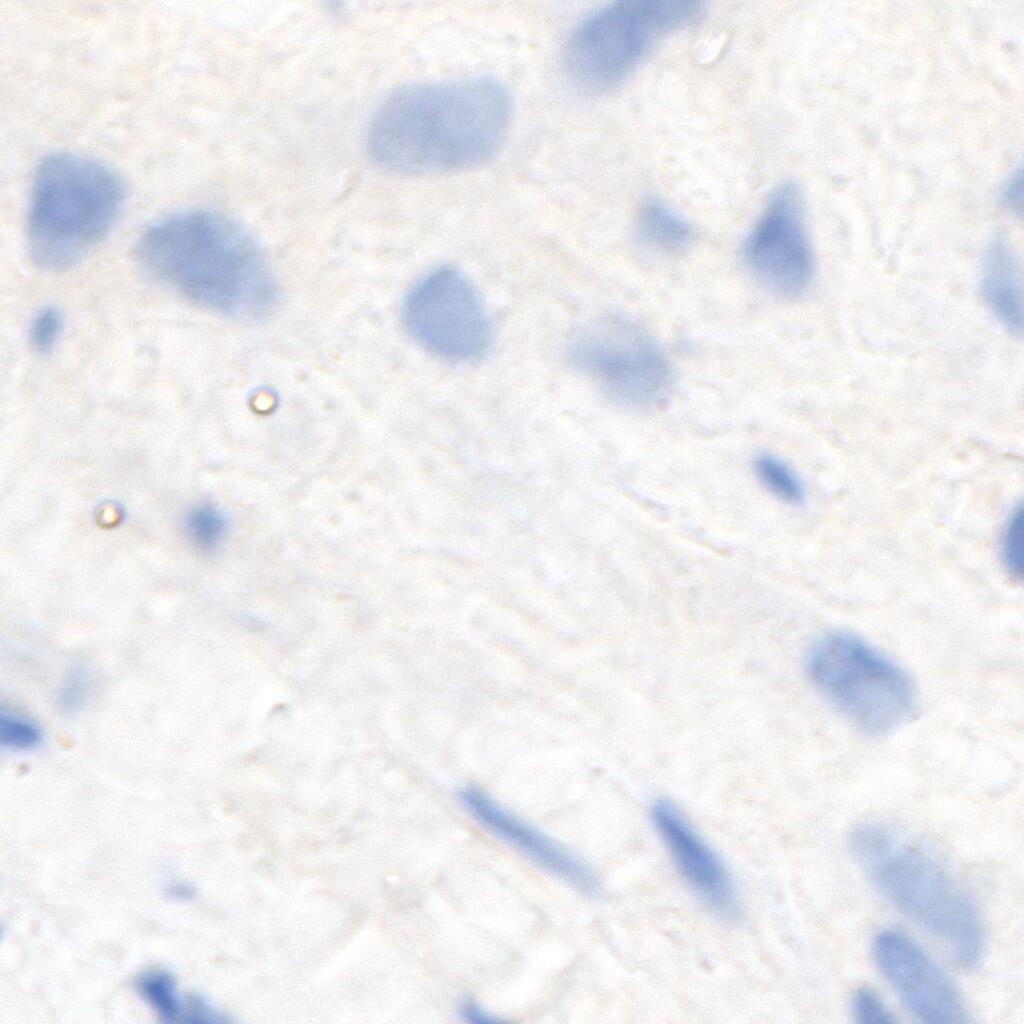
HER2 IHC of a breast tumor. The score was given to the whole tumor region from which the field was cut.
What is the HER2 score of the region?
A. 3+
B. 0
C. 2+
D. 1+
B. 0